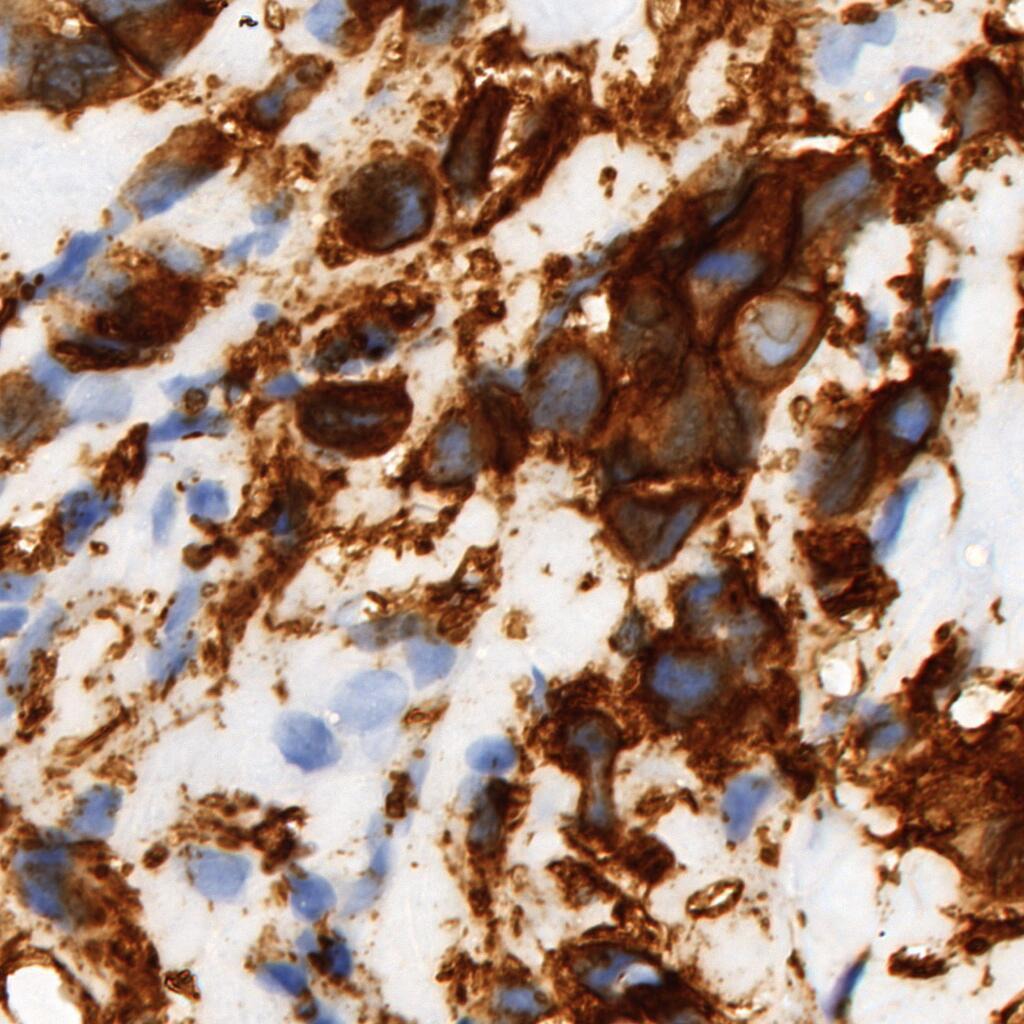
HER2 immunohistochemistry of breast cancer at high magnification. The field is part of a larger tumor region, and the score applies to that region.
Region's HER2 IHC score: 3+, positive.